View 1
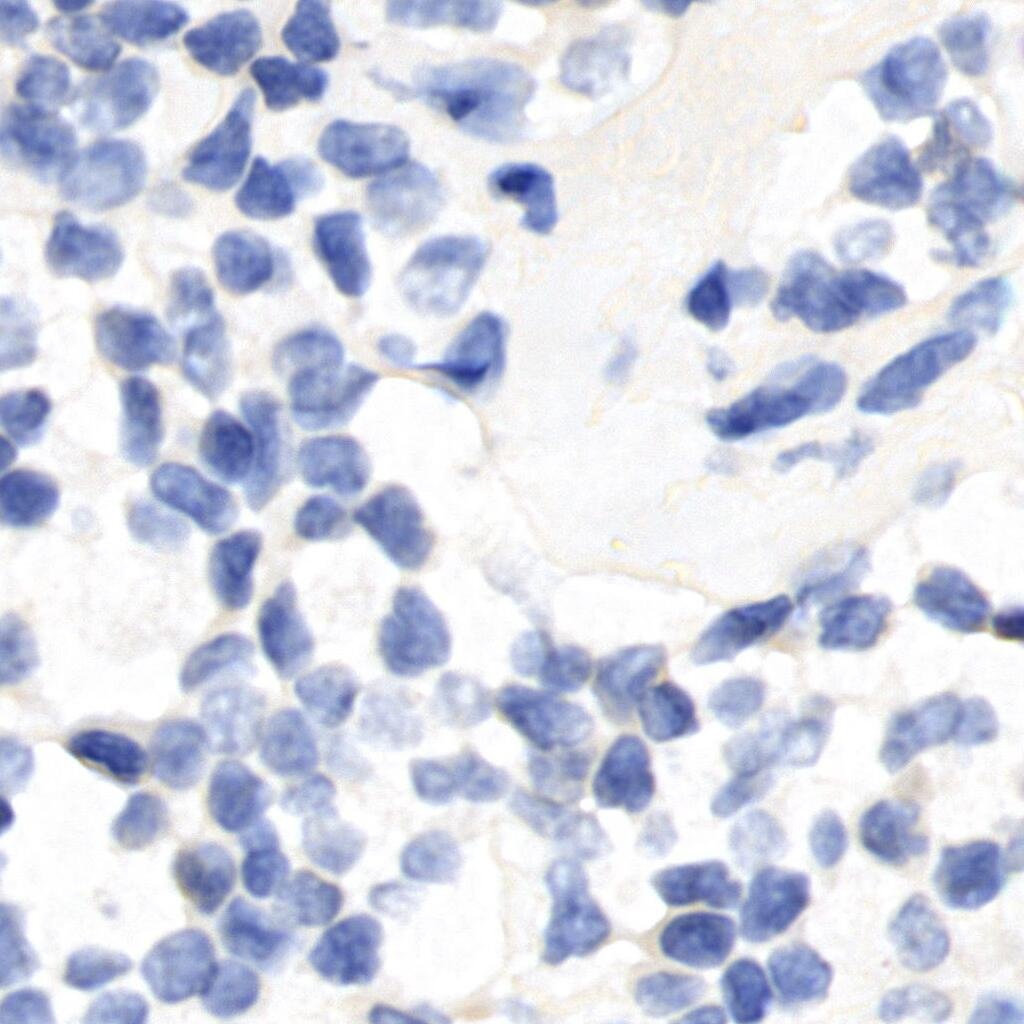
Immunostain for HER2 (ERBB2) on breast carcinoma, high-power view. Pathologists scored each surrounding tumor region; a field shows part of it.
{"region_her2_ihc_score": "0", "interpretation": "negative"}
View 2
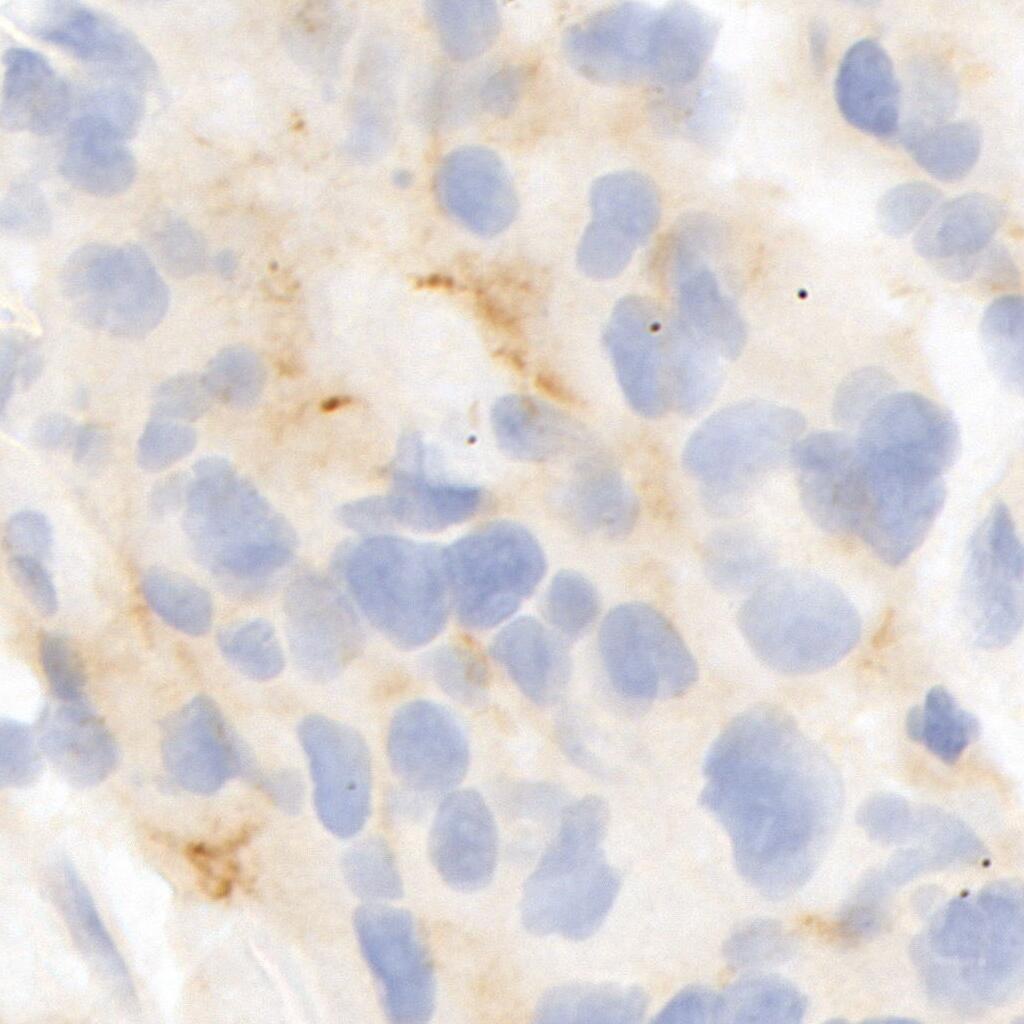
{"region_her2_score": "1+", "interpretation": "negative"}